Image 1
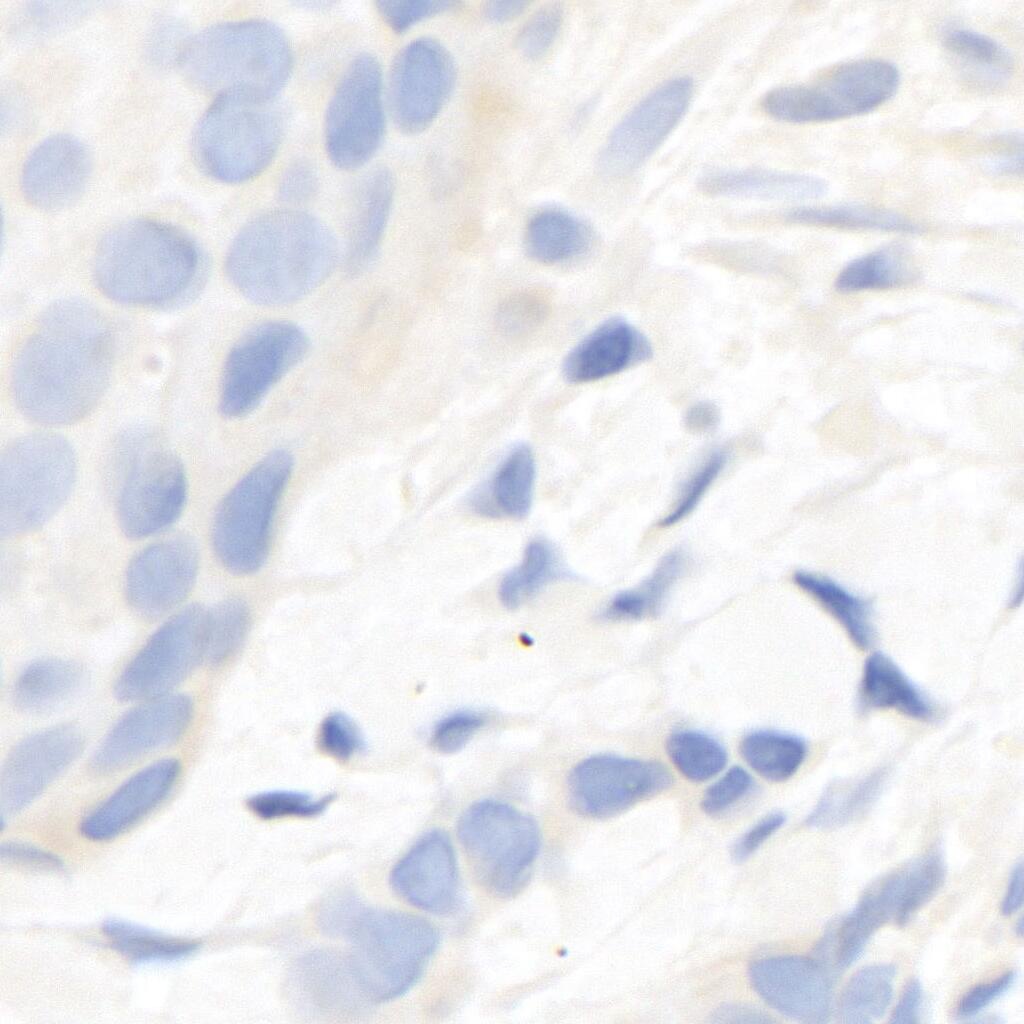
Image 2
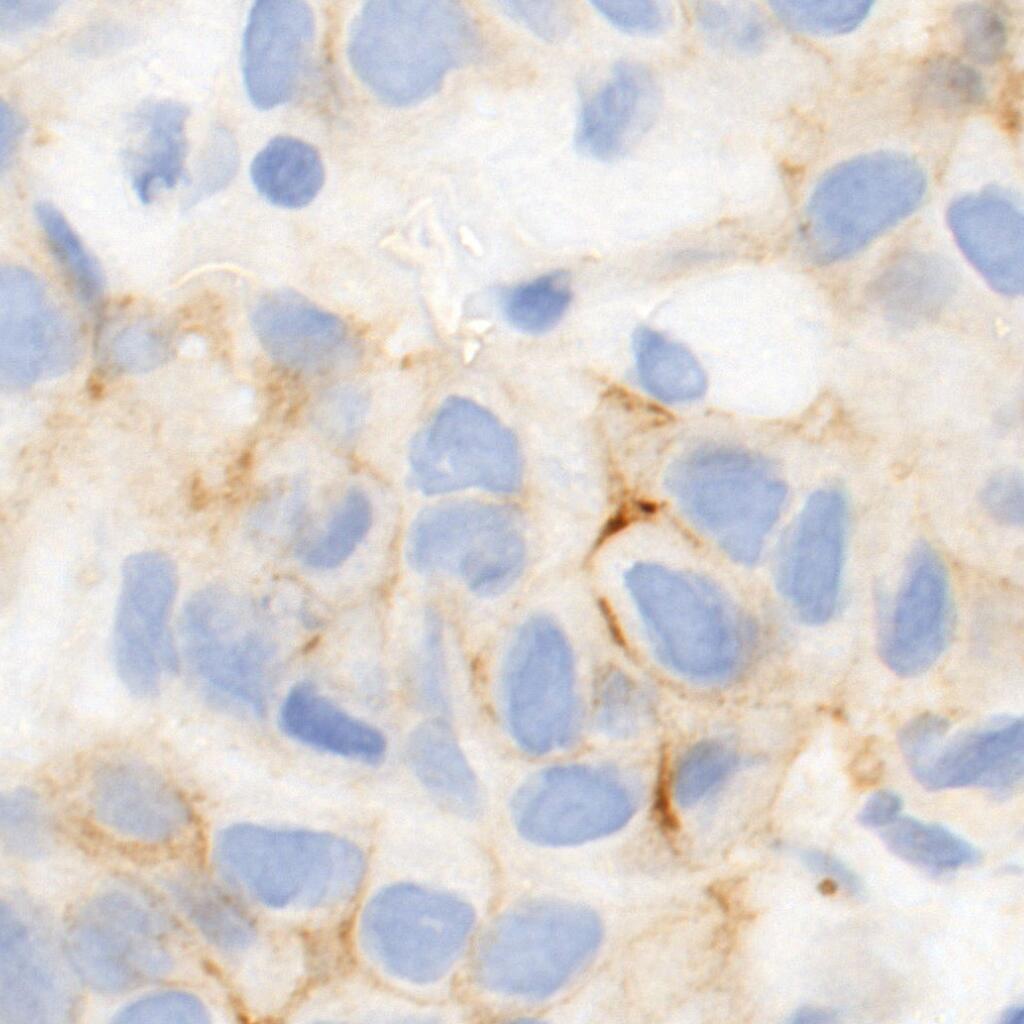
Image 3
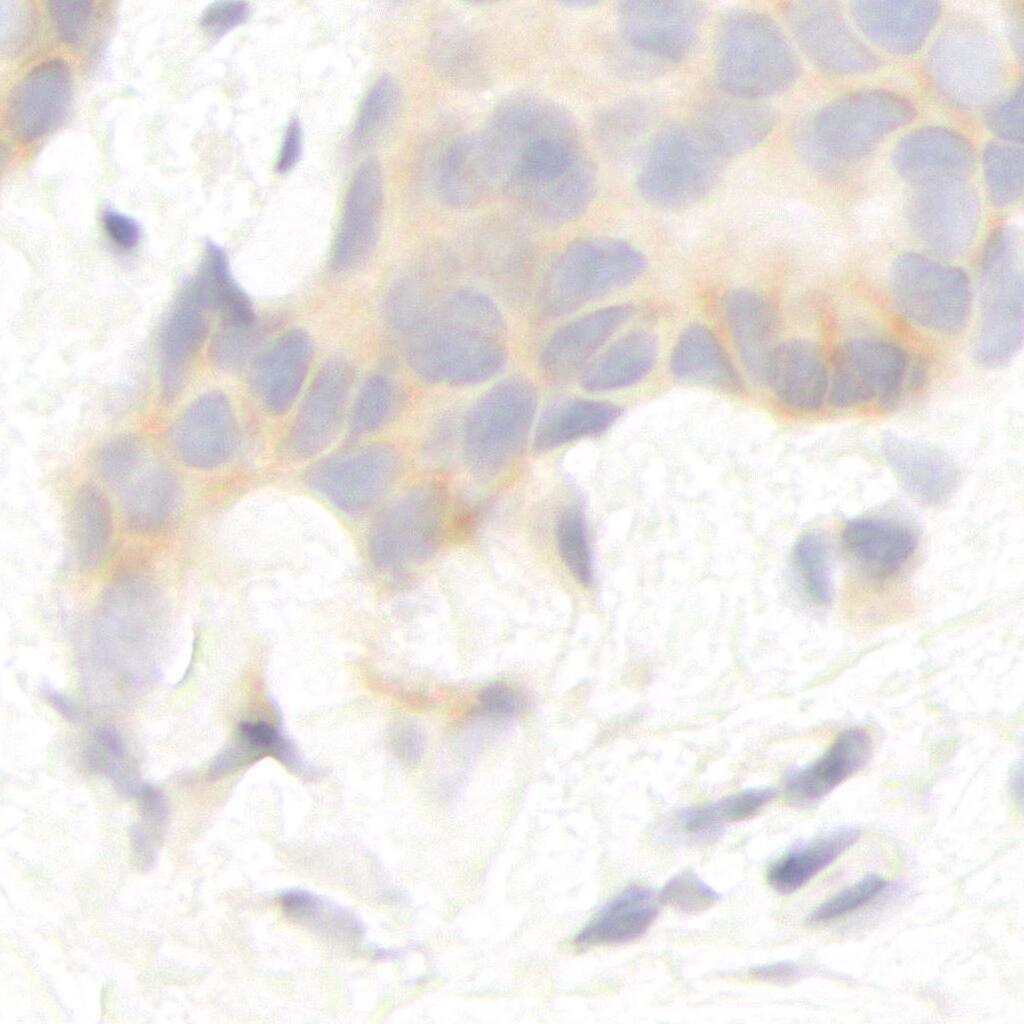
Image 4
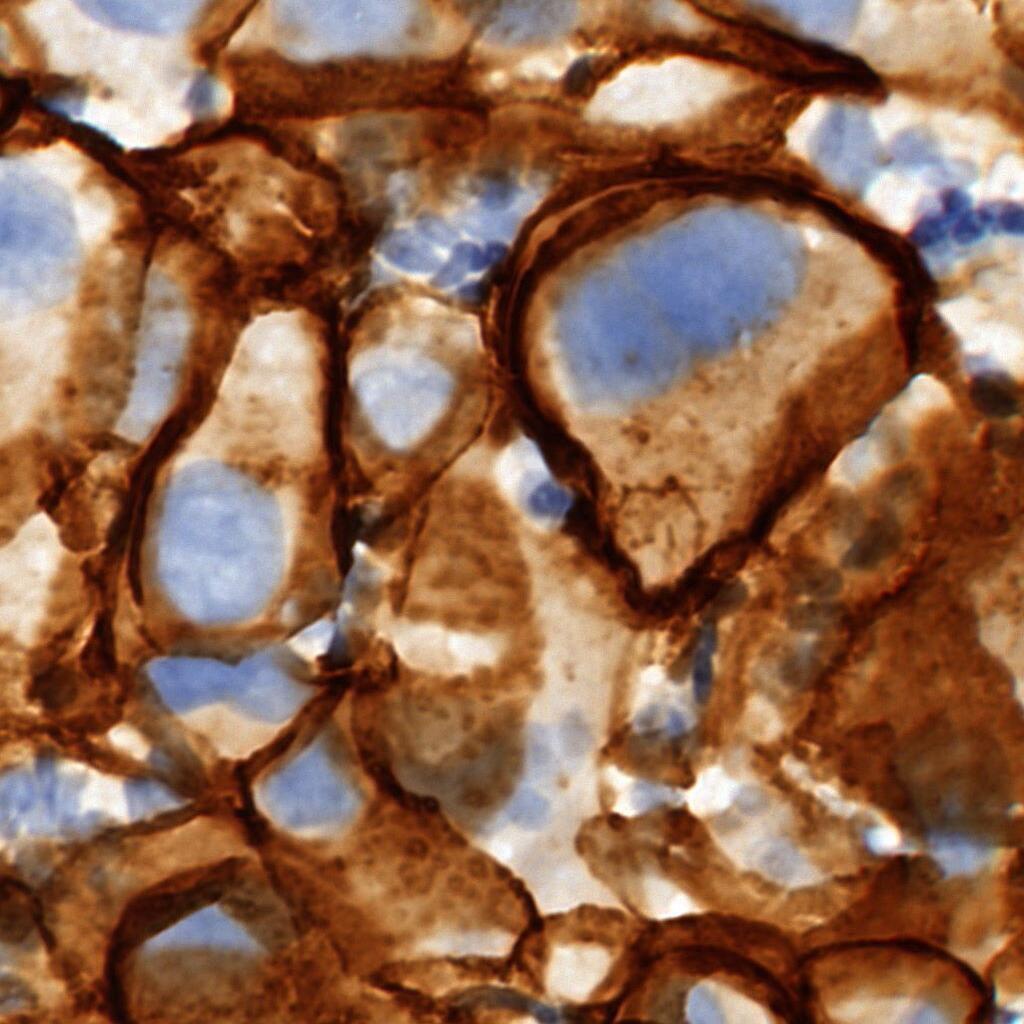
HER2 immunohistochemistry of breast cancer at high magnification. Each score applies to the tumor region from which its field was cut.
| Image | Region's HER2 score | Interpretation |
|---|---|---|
| 1 | 0 | negative |
| 2 | 1+ | negative |
| 3 | 0 | negative |
| 4 | 3+ | positive |